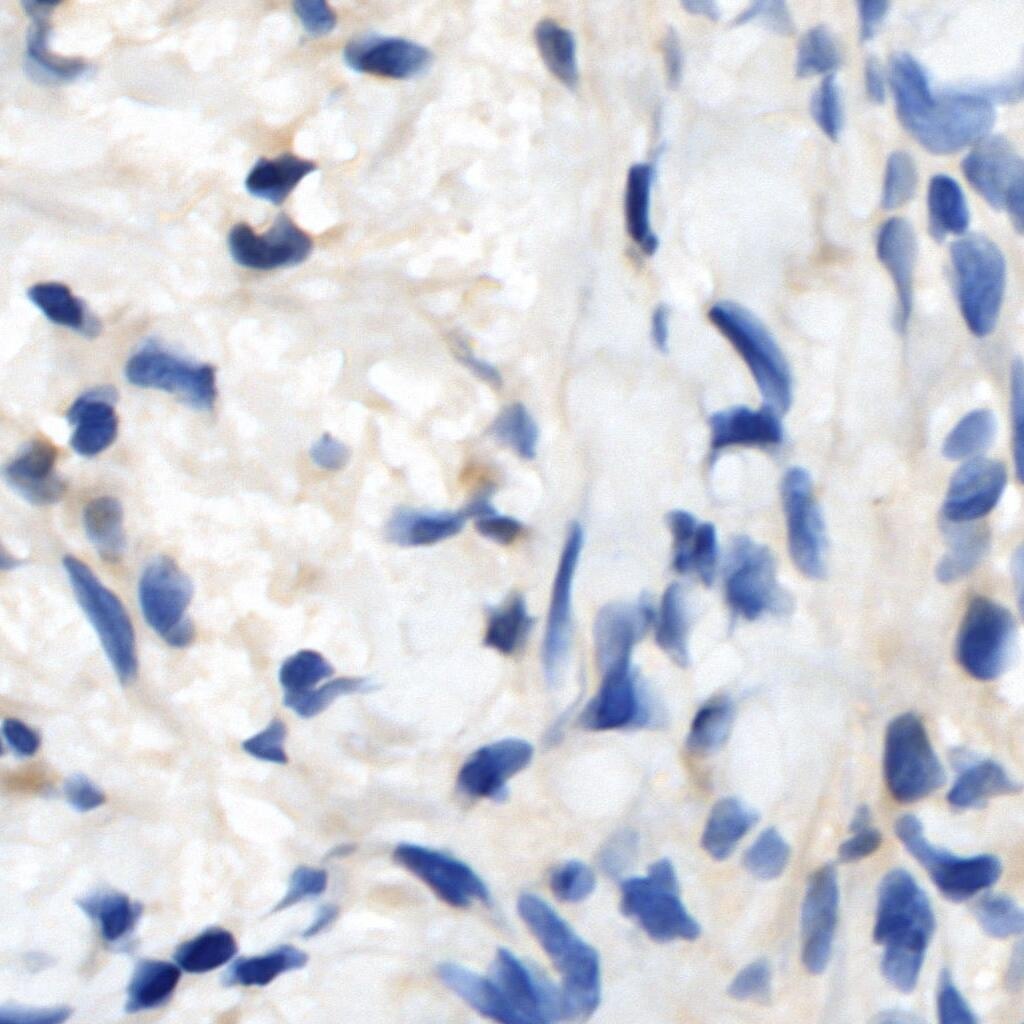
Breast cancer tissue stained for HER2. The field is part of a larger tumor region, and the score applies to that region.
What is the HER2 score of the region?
The region scores 0, which is negative.